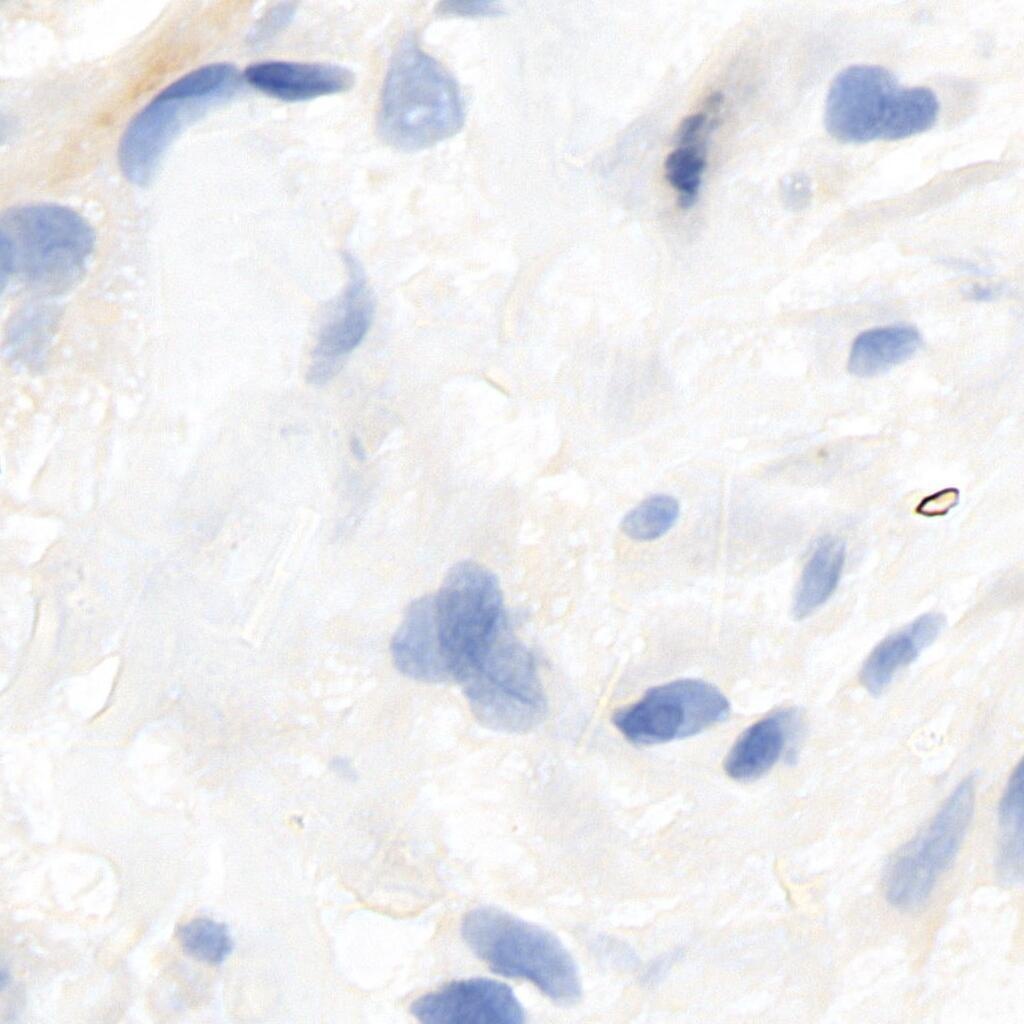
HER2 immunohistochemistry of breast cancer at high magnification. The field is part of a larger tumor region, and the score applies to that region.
Region's HER2 IHC score: 0
Interpretation: negative